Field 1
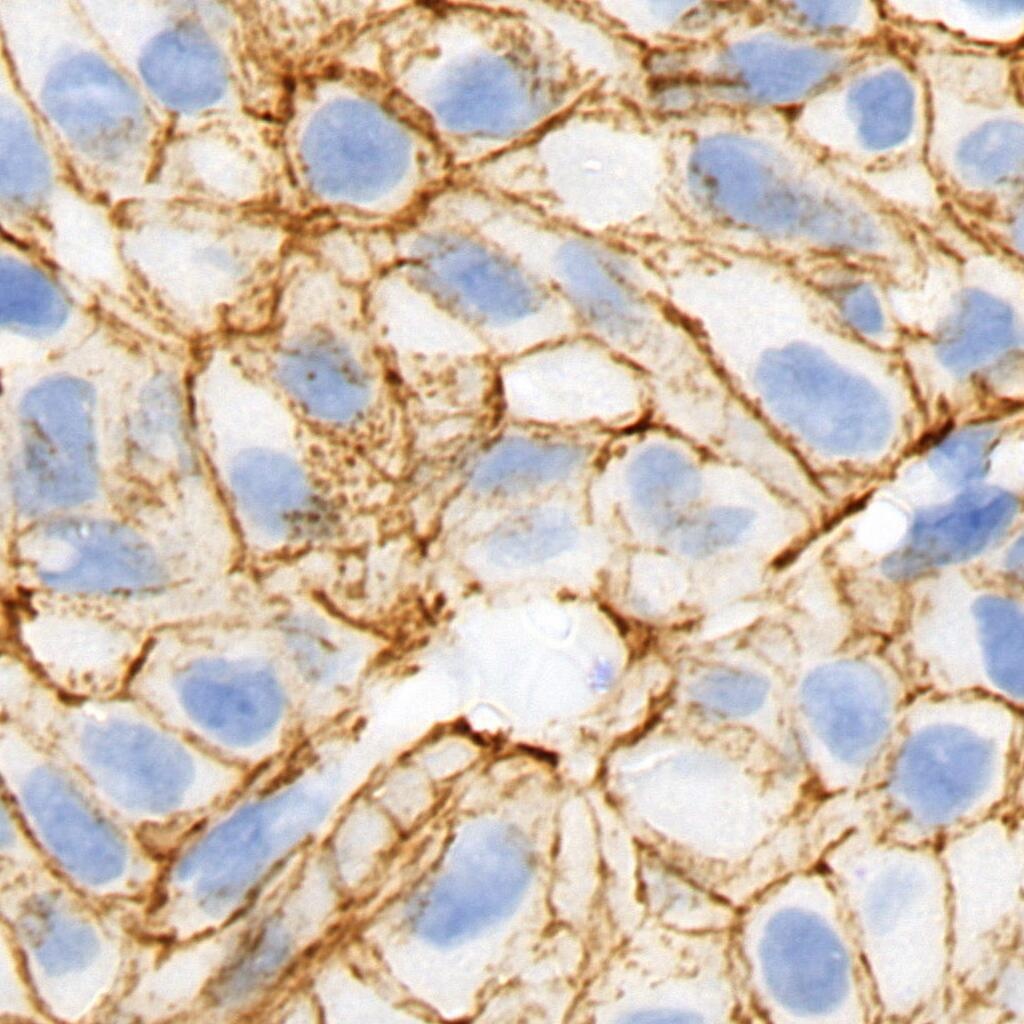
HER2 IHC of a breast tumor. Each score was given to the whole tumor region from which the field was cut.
IHC score of the tumor region: 2+
Interpretation: equivocal
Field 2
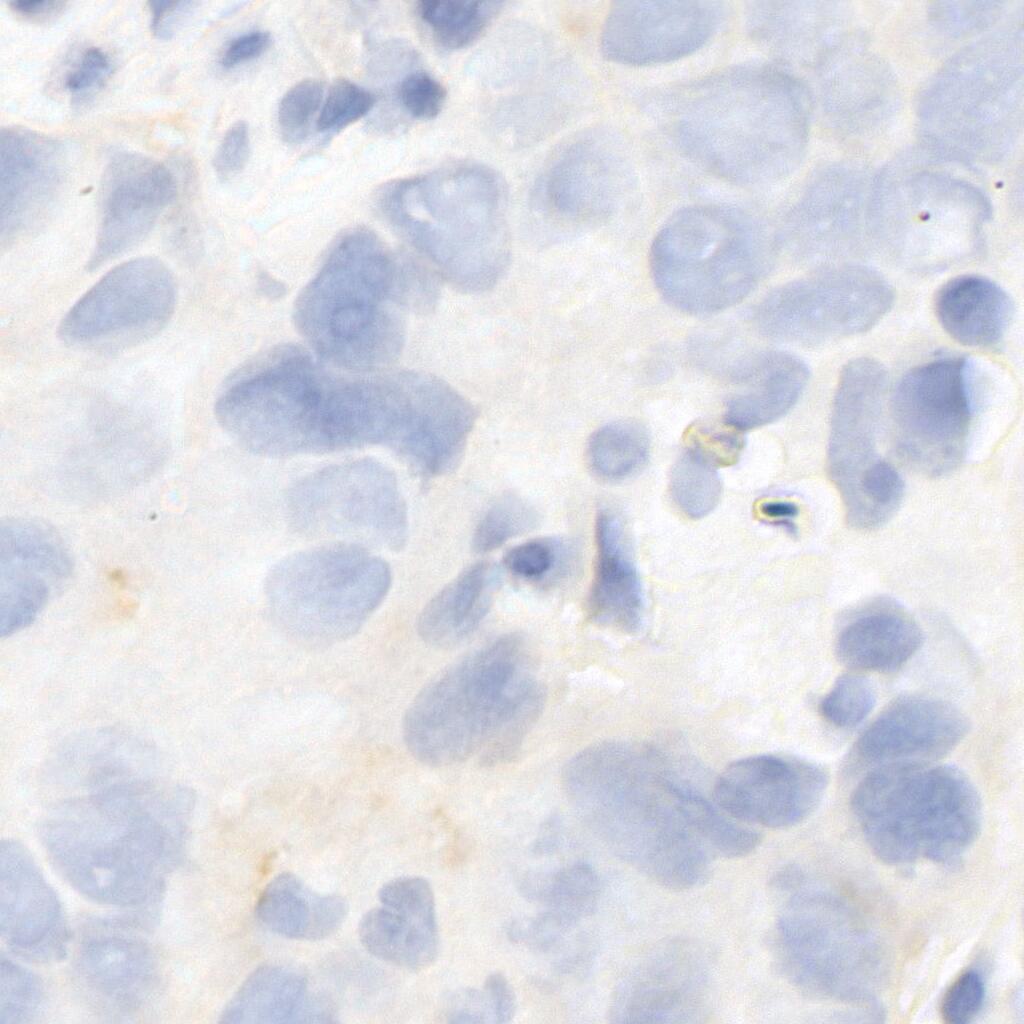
Region's HER2 IHC score: 0
Interpretation: negative
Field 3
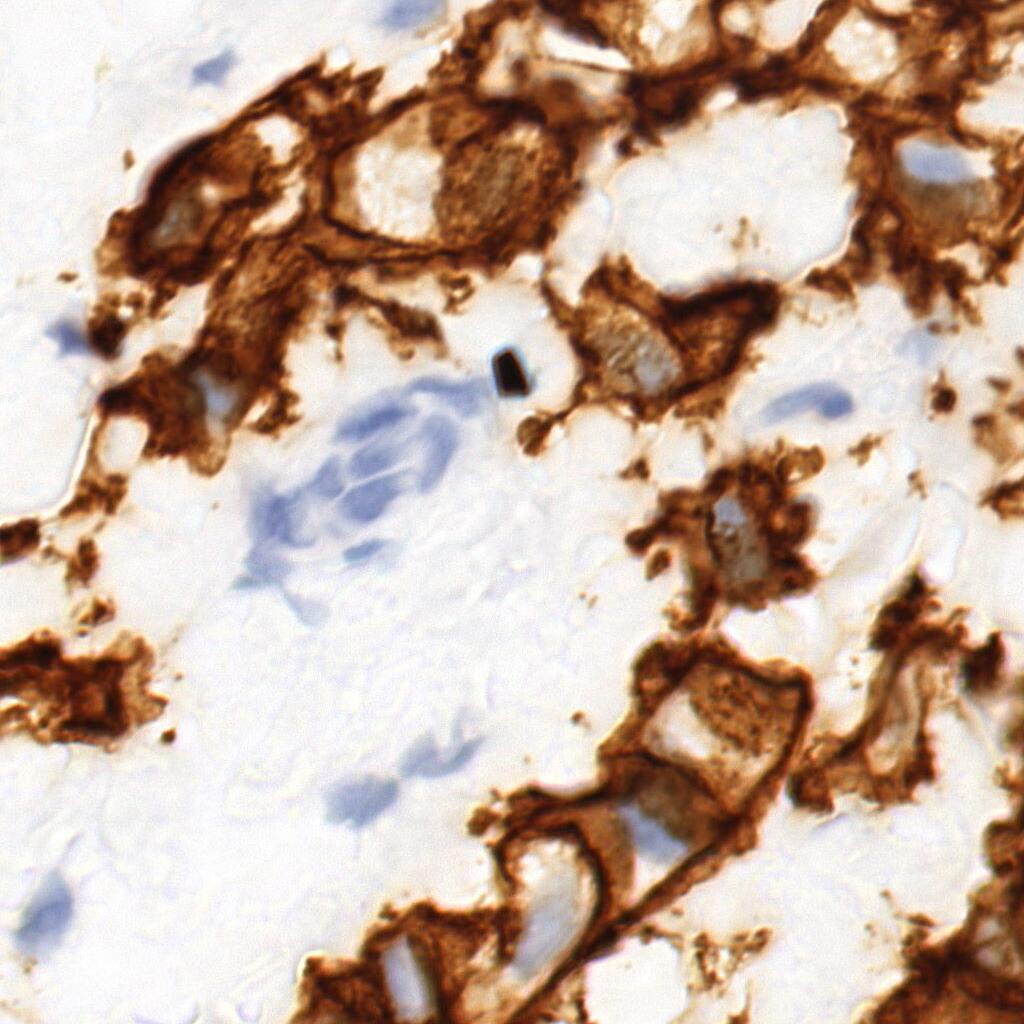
IHC score of the tumor region: 3+
Interpretation: positive
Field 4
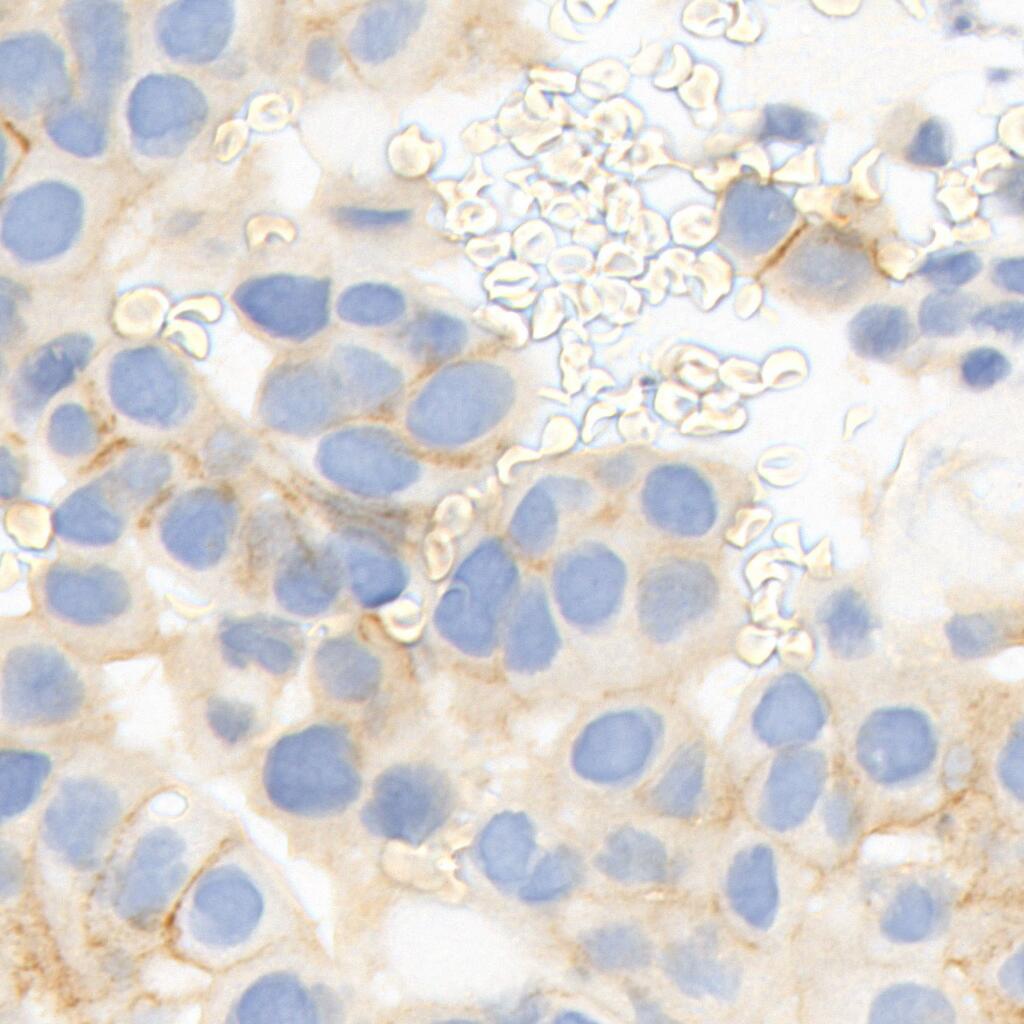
IHC score of the tumor region: 1+
Interpretation: negative